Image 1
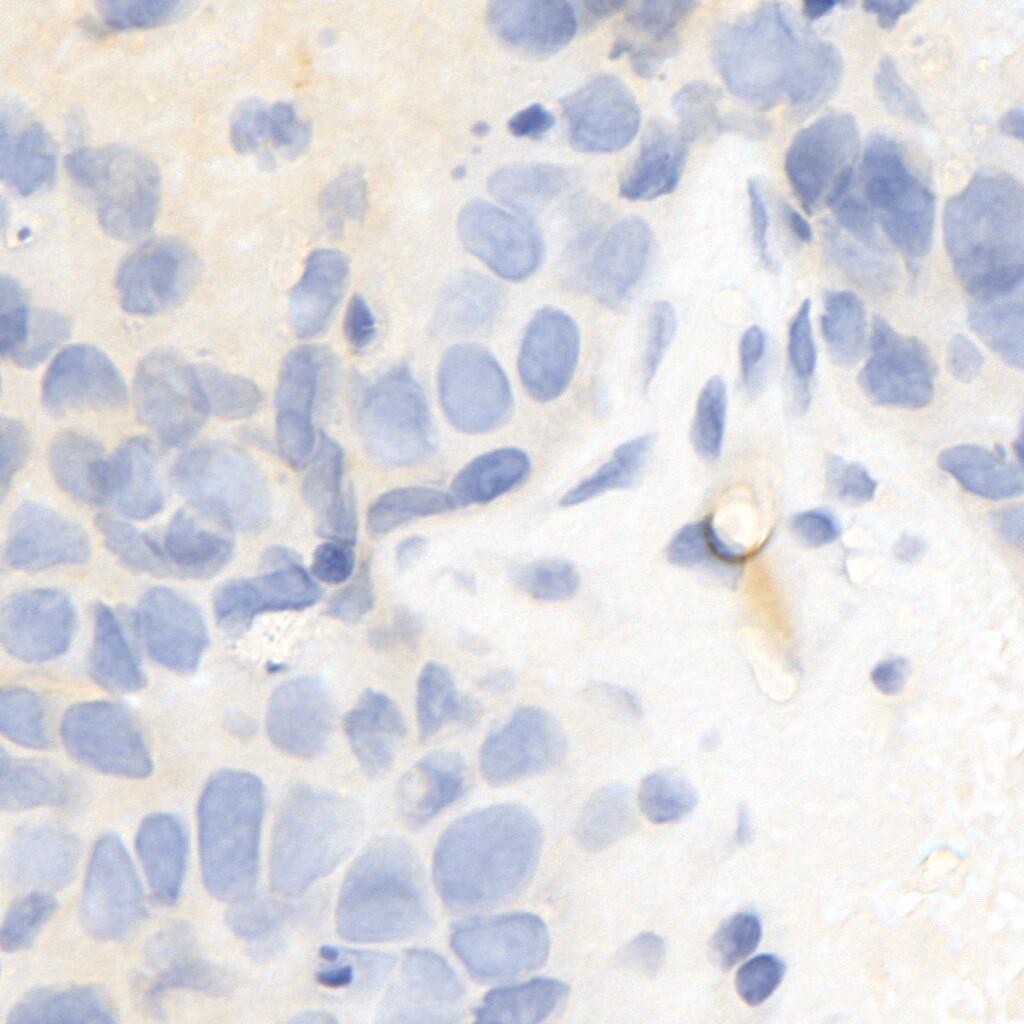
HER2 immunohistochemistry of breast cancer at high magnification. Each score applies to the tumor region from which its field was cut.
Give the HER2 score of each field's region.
The region scores 0, which is negative.
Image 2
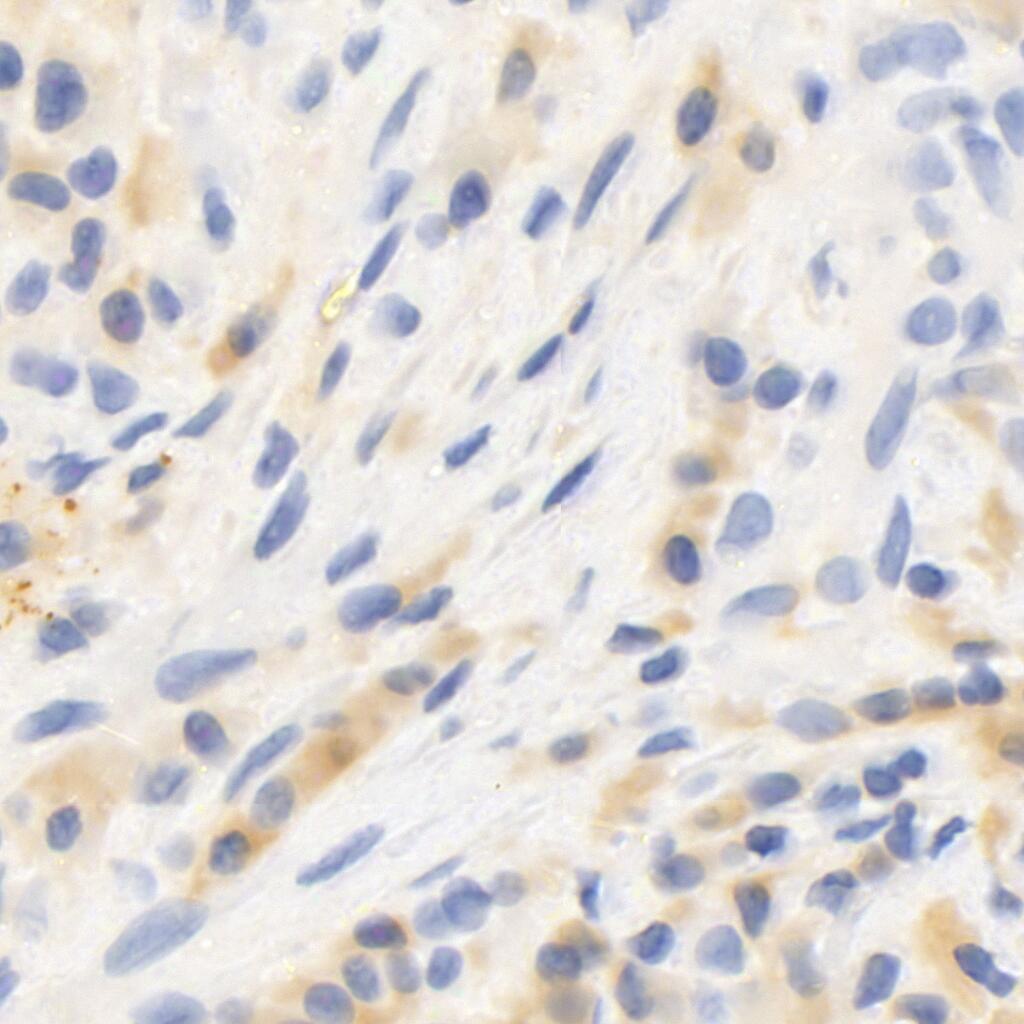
HER2 score of the region: 1+, negative.
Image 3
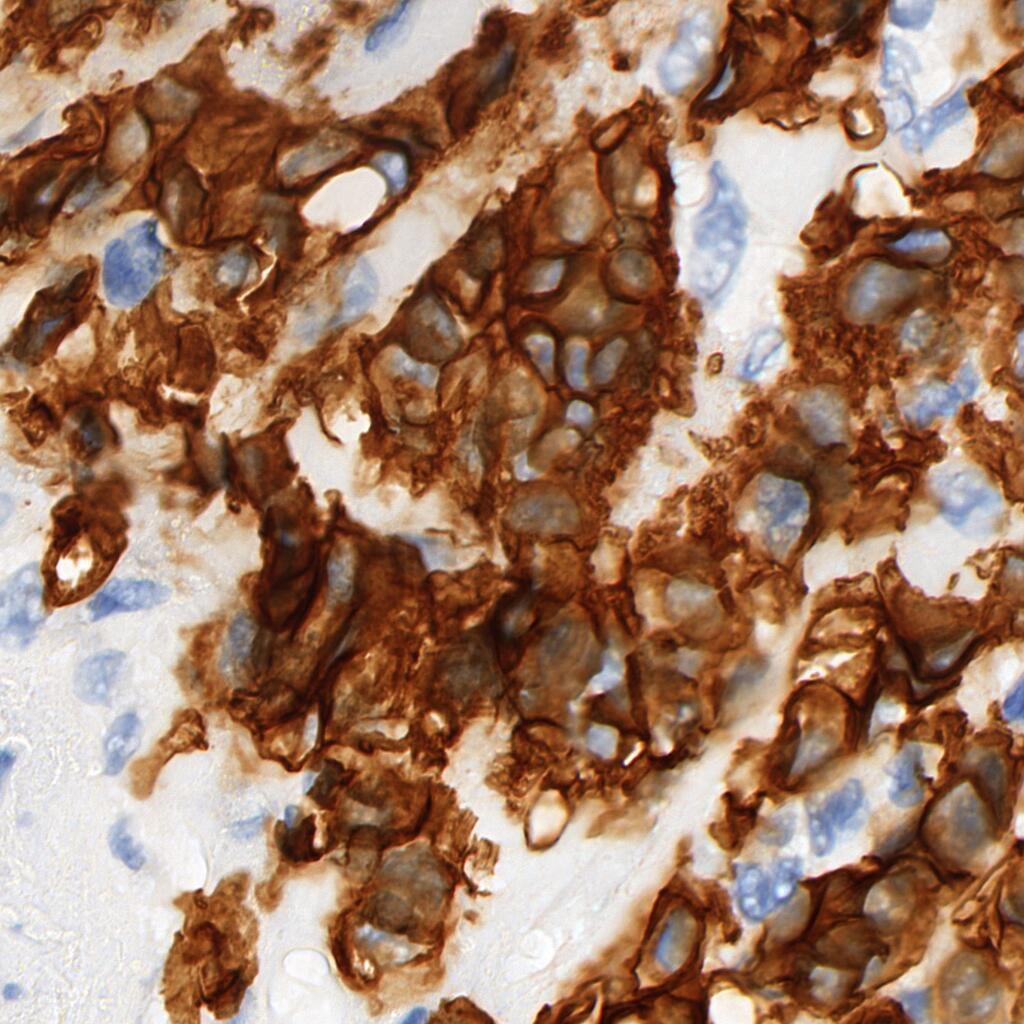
The region scores 3+, which is positive.
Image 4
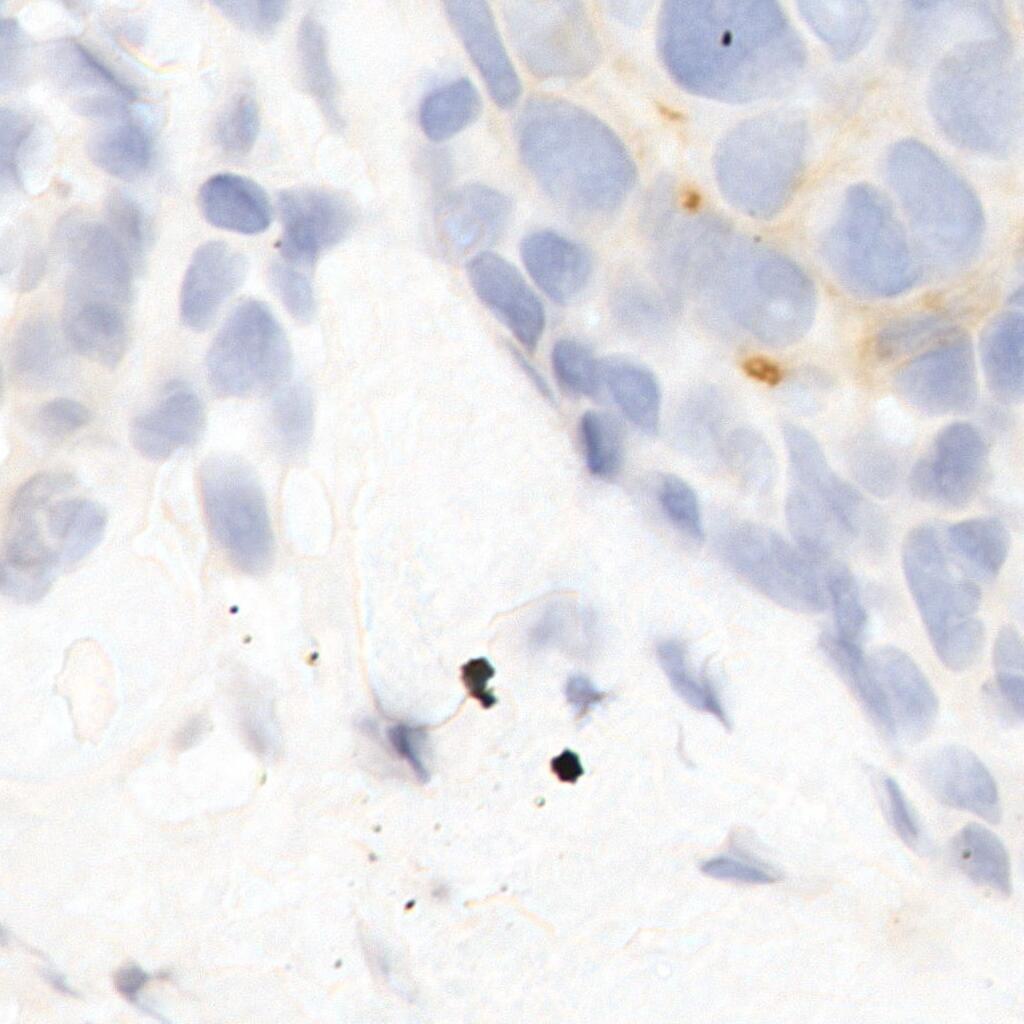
The region is negative for HER2 by immunohistochemistry (score 0).